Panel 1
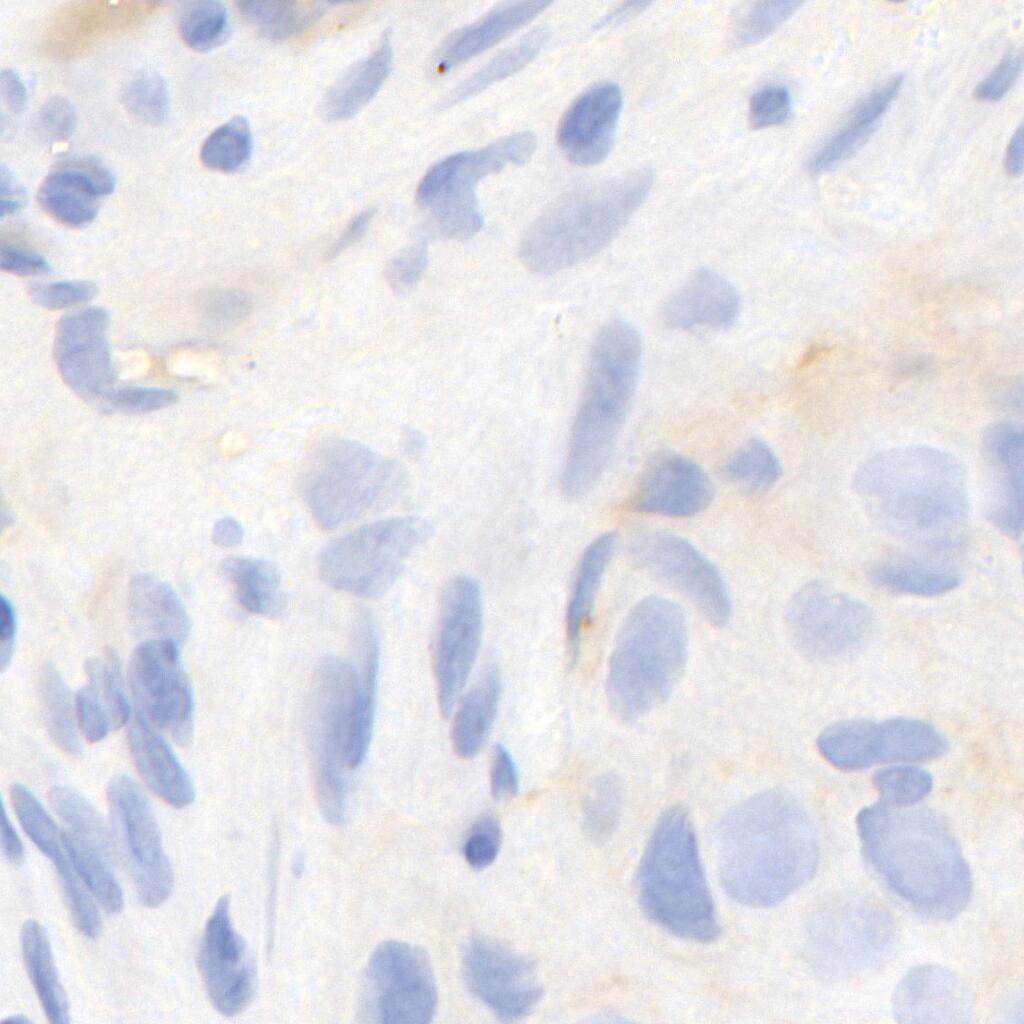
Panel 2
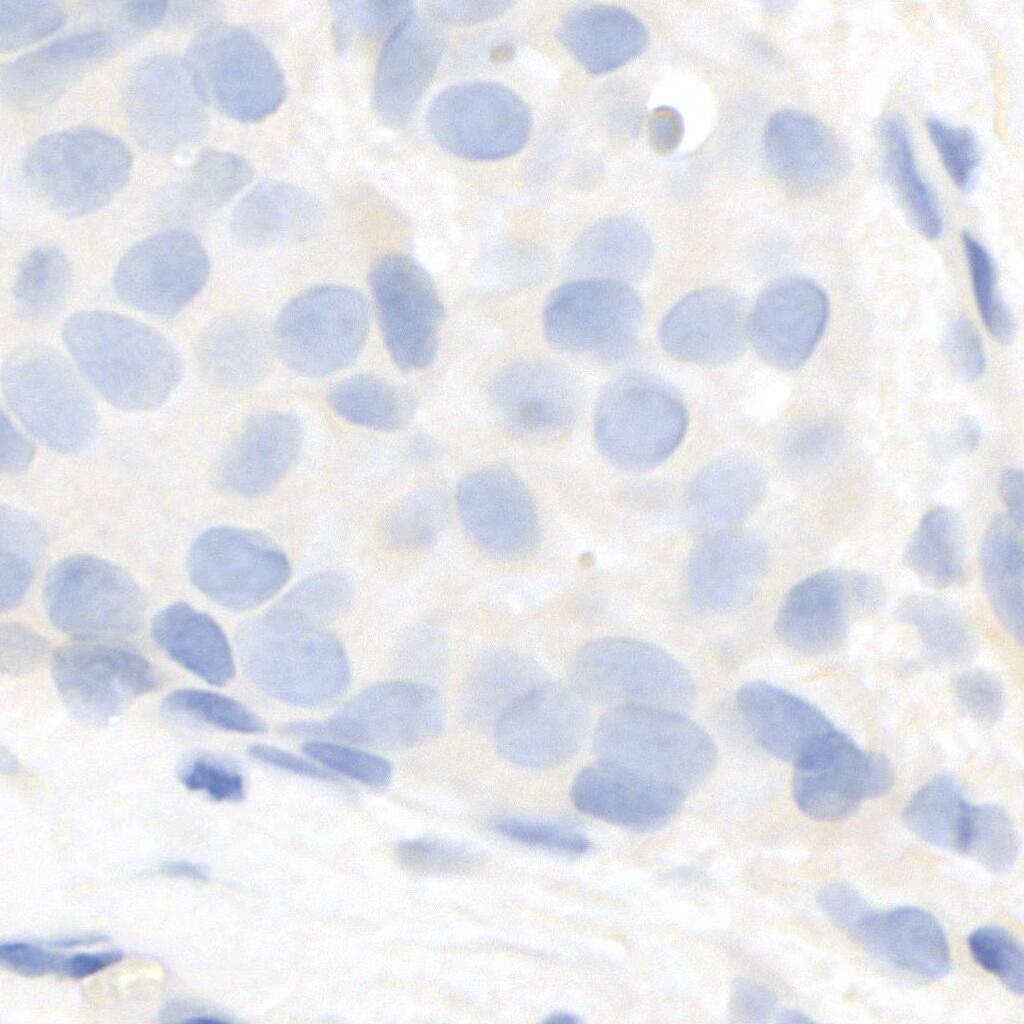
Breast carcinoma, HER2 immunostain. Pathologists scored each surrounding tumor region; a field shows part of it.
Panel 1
{"region_her2_ihc_score": "0", "interpretation": "negative"}
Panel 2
{"region_her2_score": "0", "interpretation": "negative"}